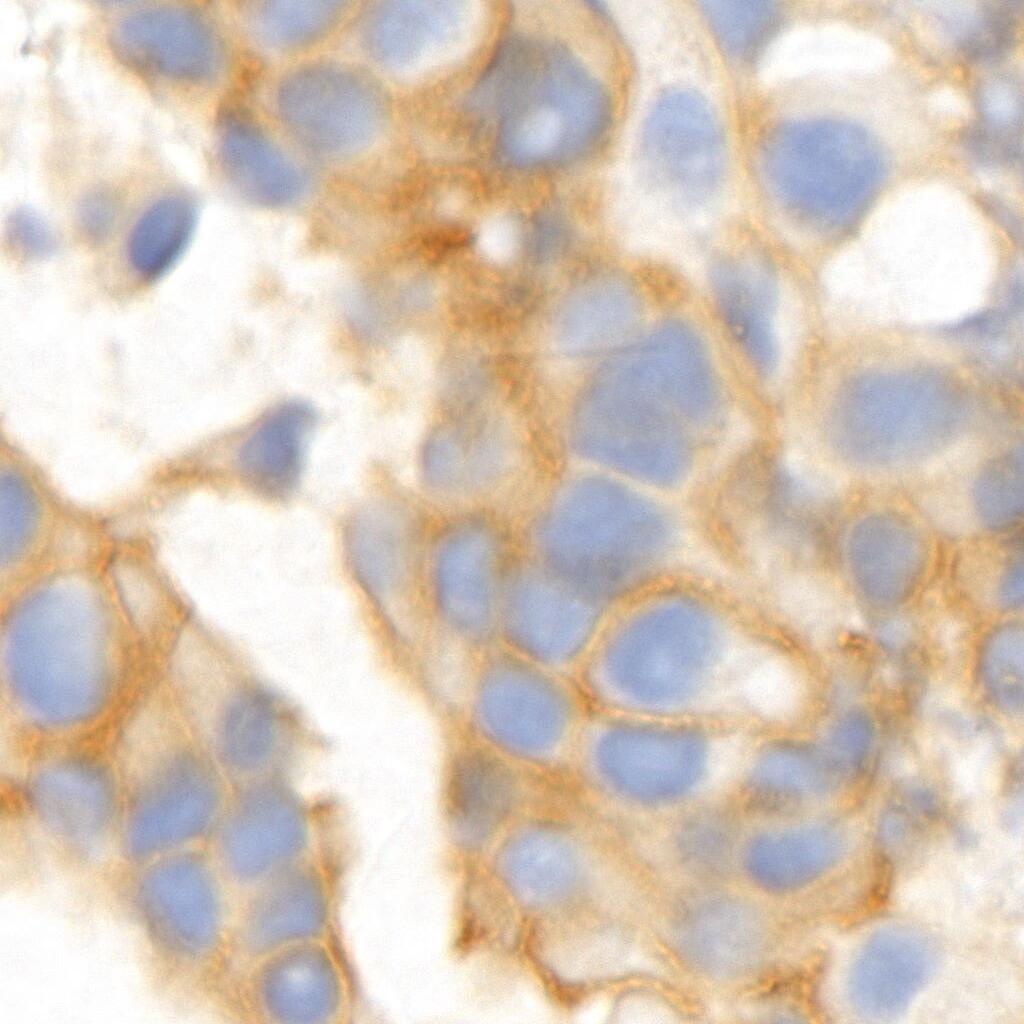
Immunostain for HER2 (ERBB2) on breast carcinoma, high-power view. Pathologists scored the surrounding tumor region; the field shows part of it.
The region scores 2+, a score defined as weak to moderate complete membrane staining in more than 10% of tumor cells. The result is equivocal. A patient's HER2 score is read over the whole tumor, not one field.